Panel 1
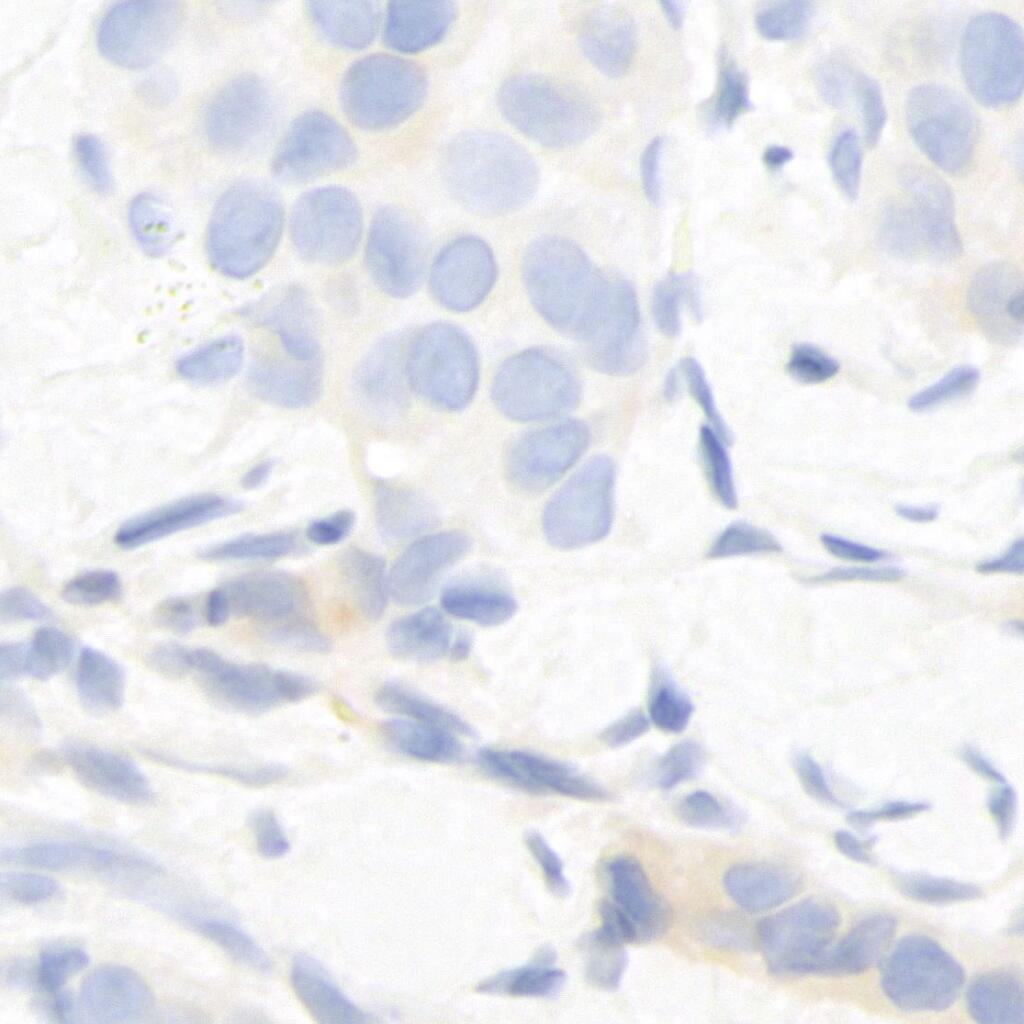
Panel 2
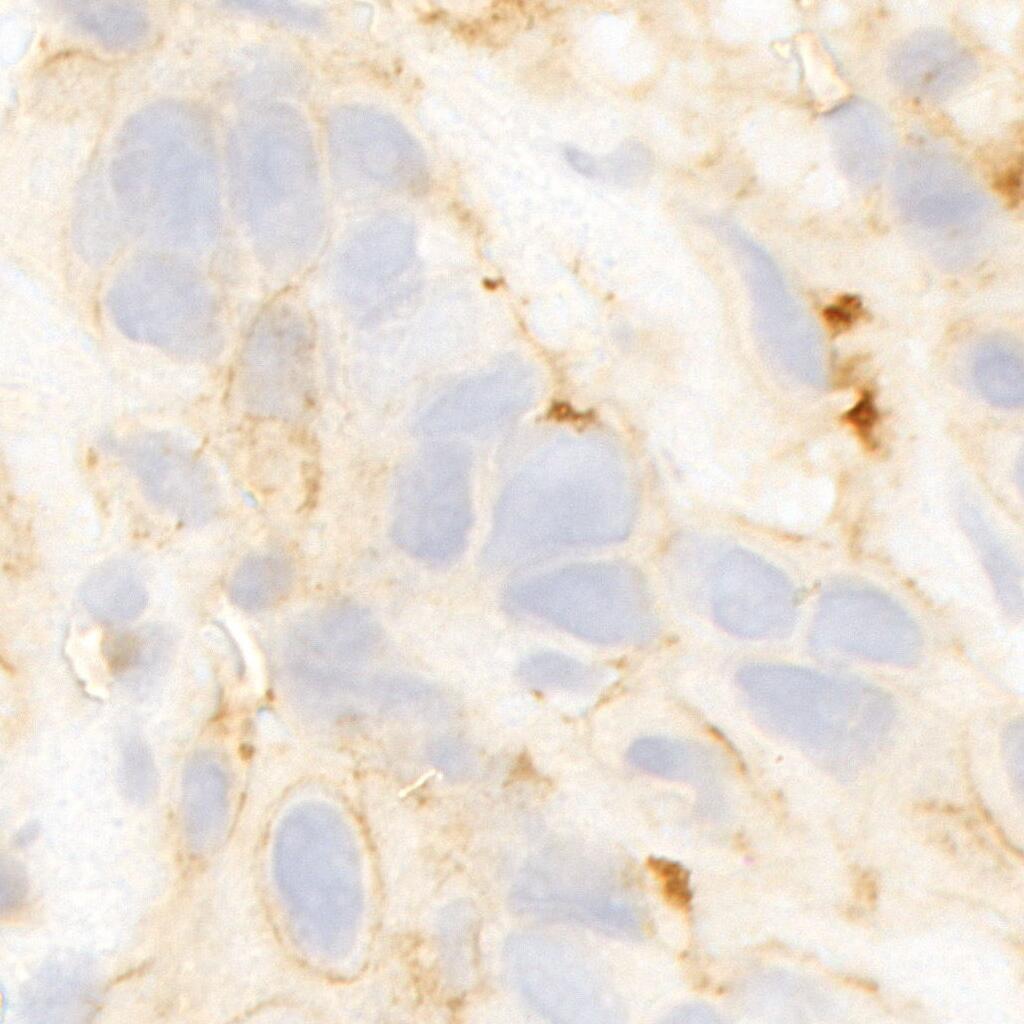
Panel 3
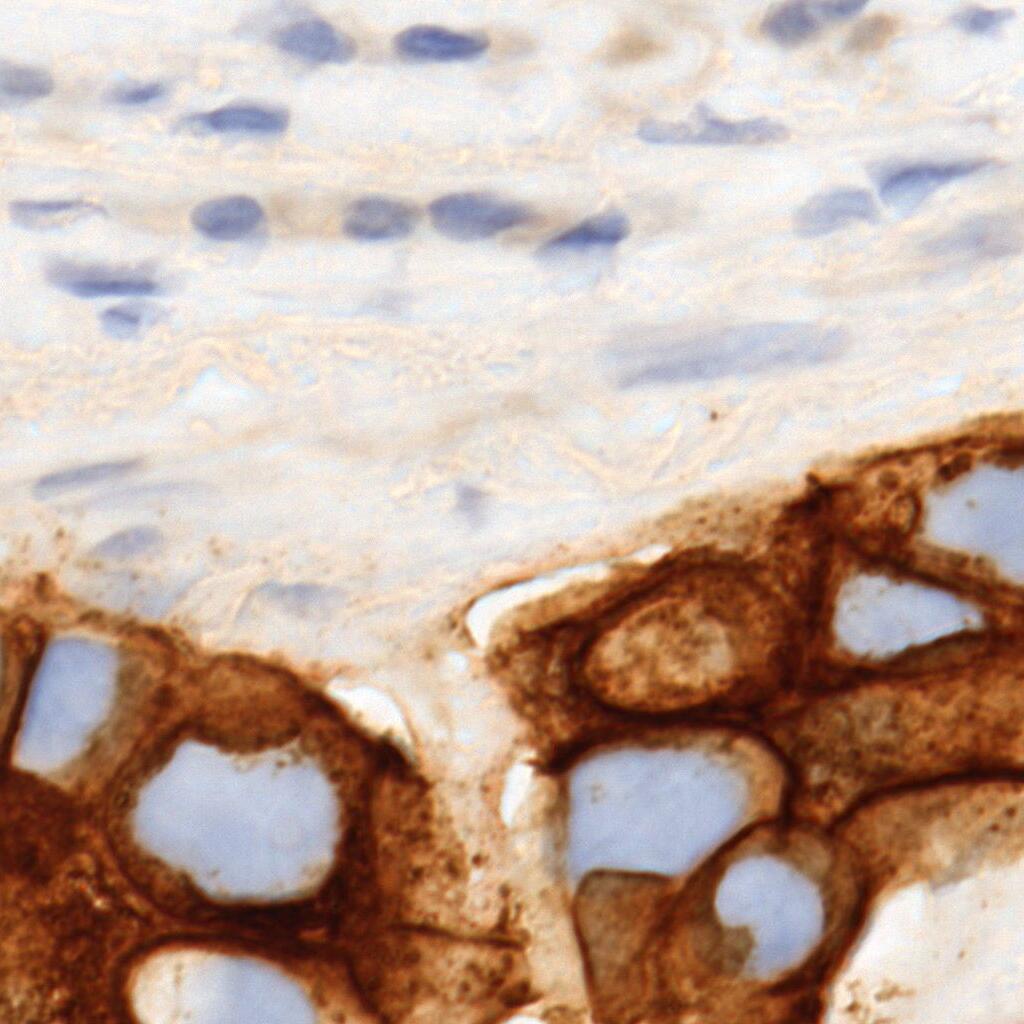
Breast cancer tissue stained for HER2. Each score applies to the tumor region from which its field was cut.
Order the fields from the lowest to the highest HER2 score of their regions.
Panel 1 (0), Panel 2 (1+), Panel 3 (3+).
Panel 1: negative.
Panel 2: negative.
Panel 3: positive.